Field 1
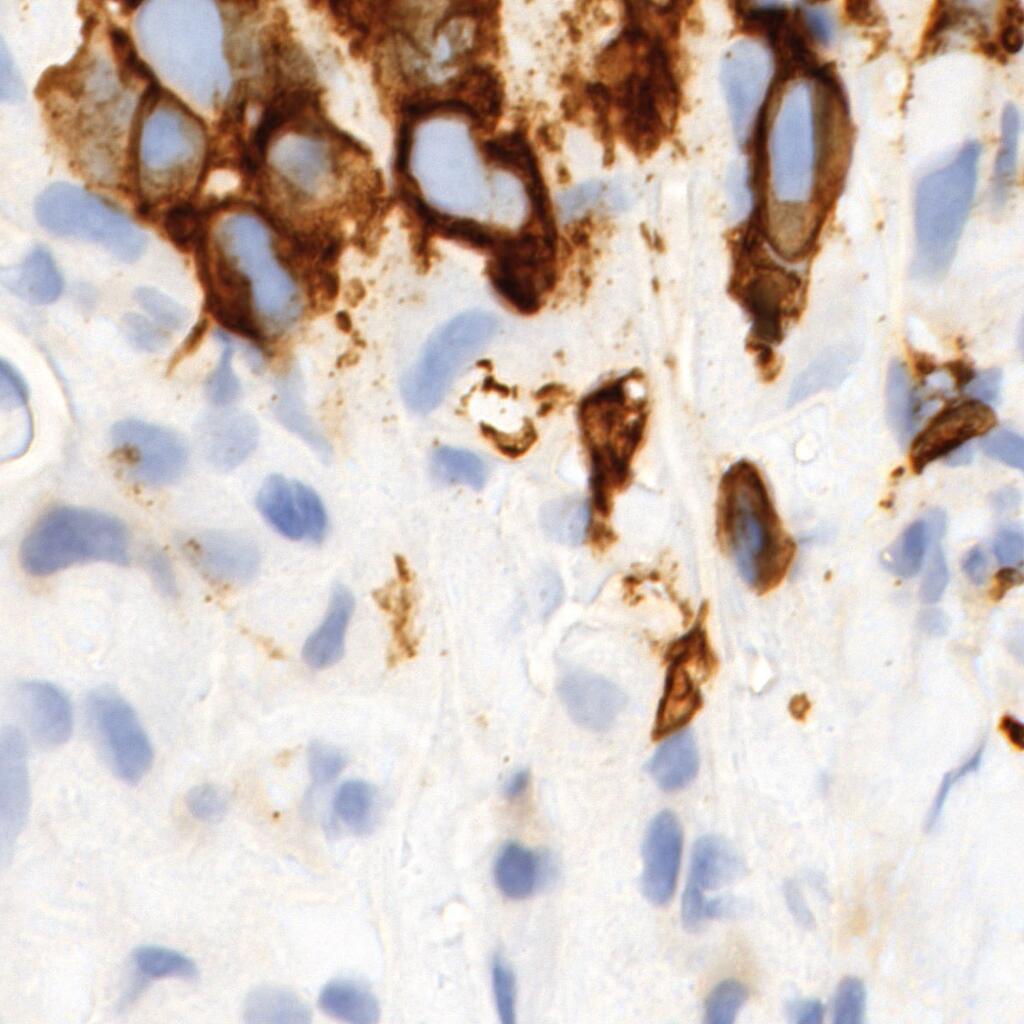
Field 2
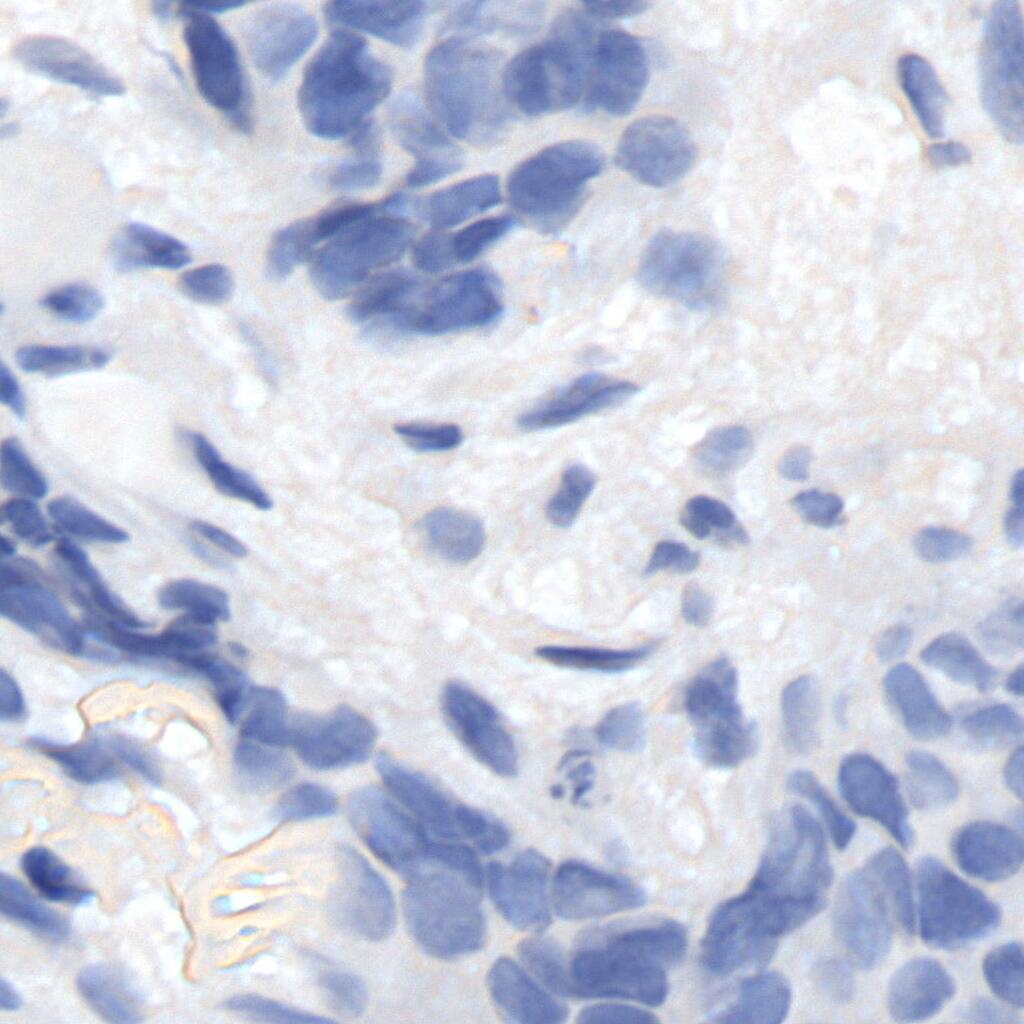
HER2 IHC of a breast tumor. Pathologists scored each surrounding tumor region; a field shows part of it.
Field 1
The region is positive for HER2 by immunohistochemistry (score 3+).
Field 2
The region scores 0, which is negative.